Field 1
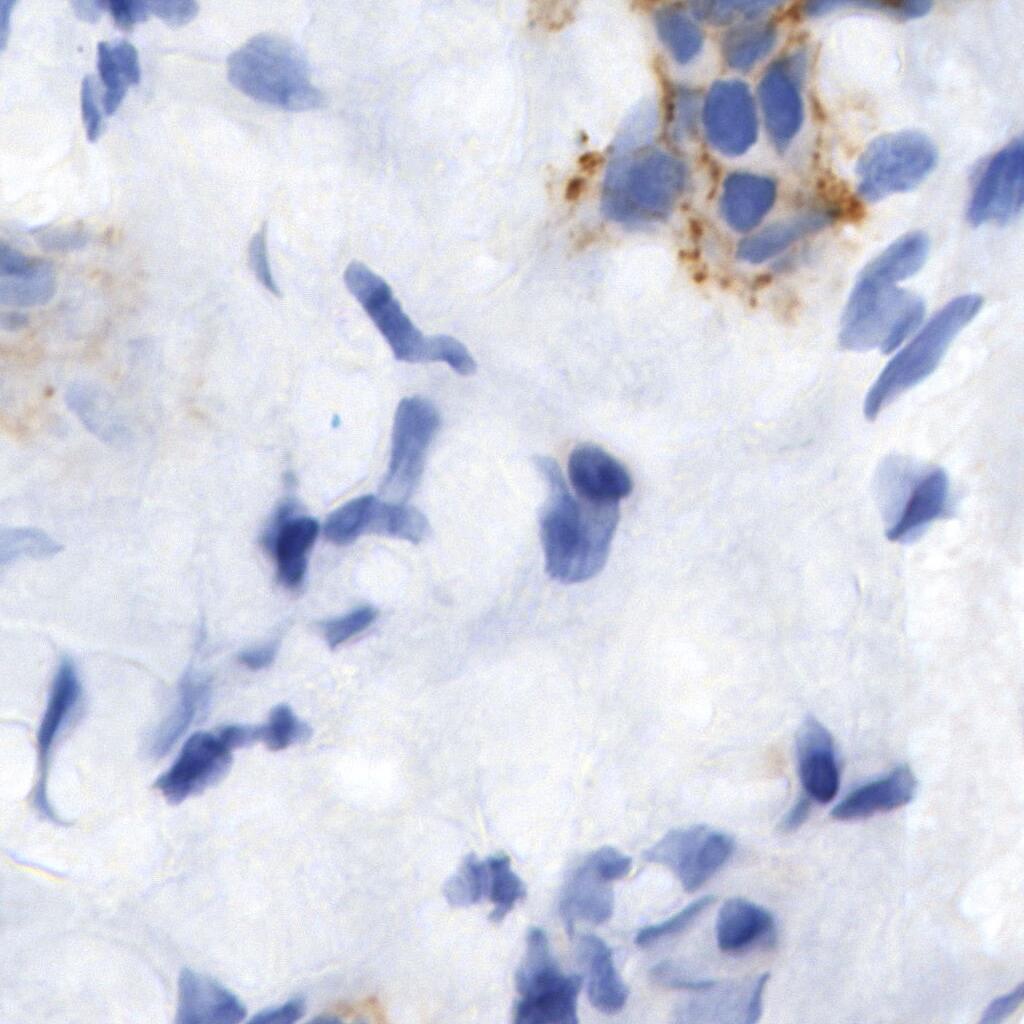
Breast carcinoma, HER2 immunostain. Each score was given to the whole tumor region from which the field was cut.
HER2 score of the region: 1+ (negative).
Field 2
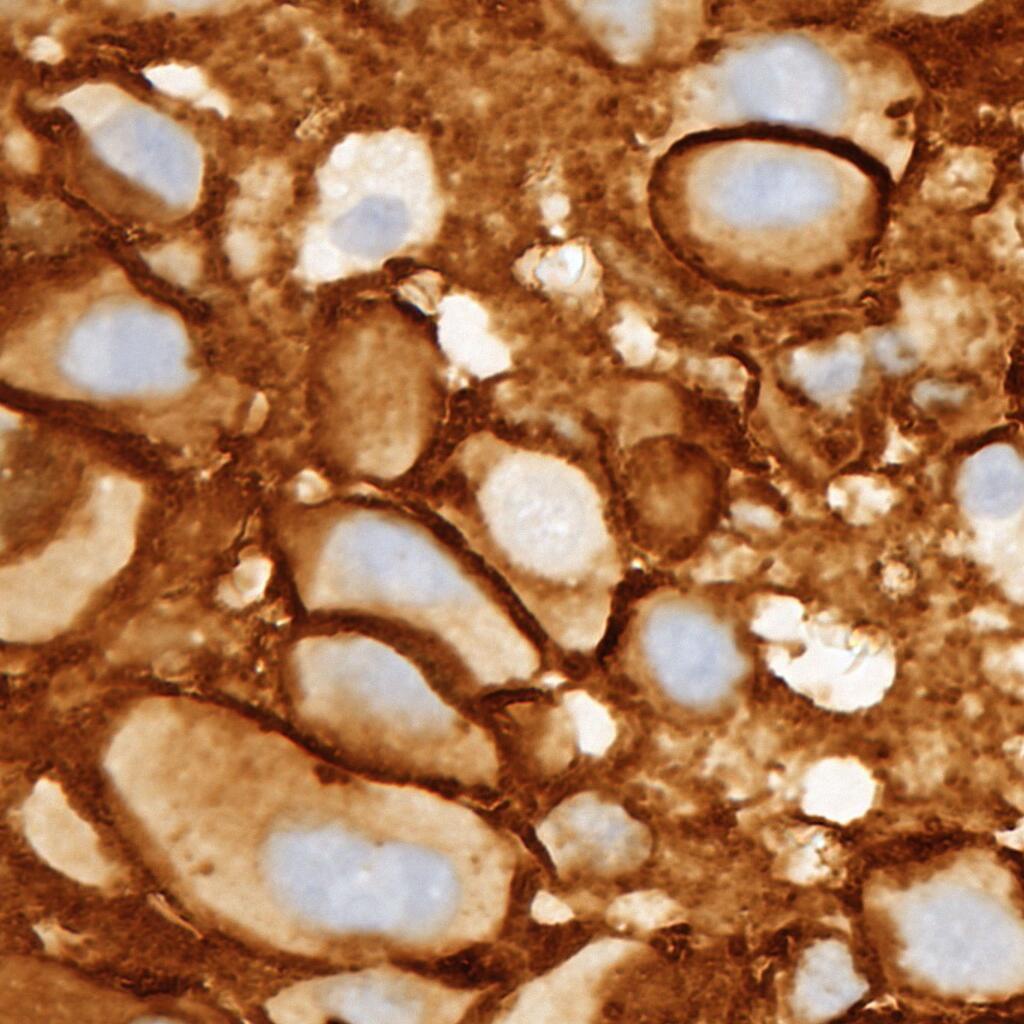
HER2 score of the region: 3+, positive.
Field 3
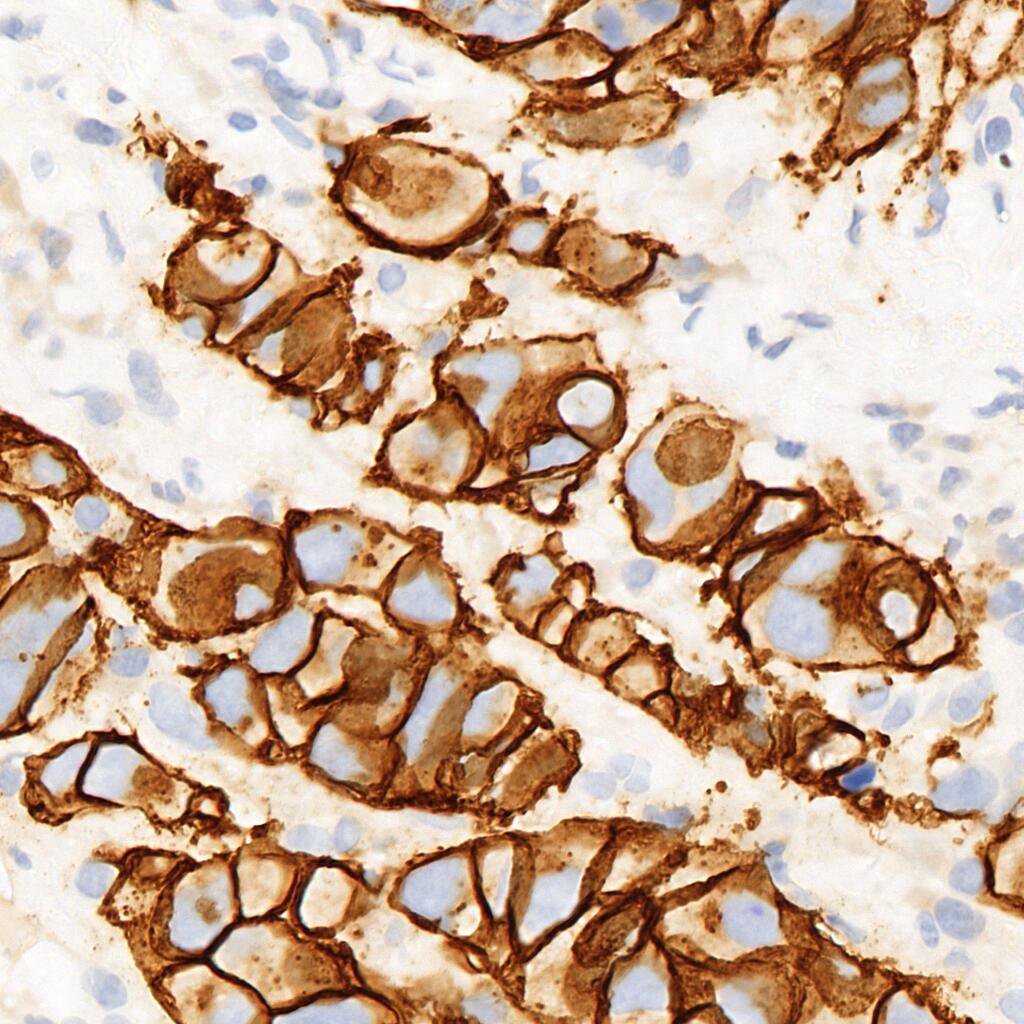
The region scores 3+, which is positive.